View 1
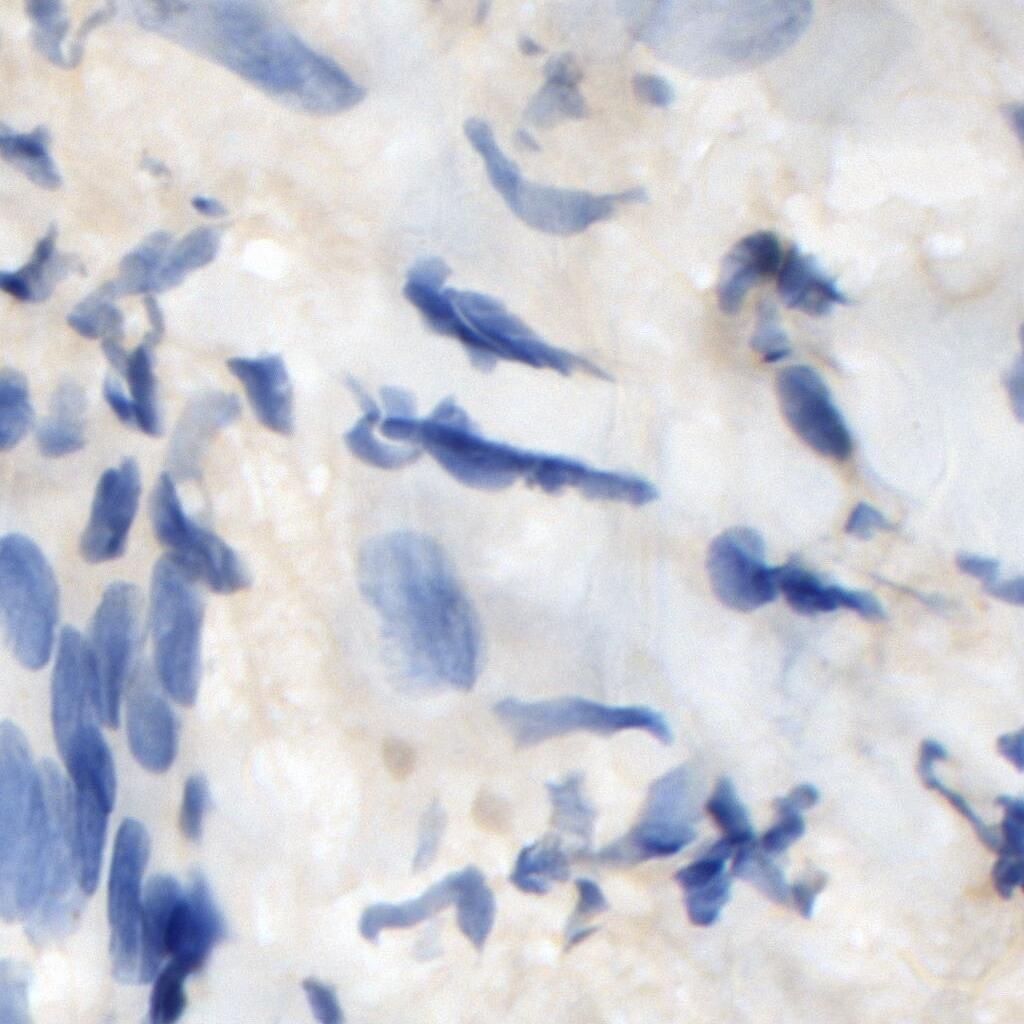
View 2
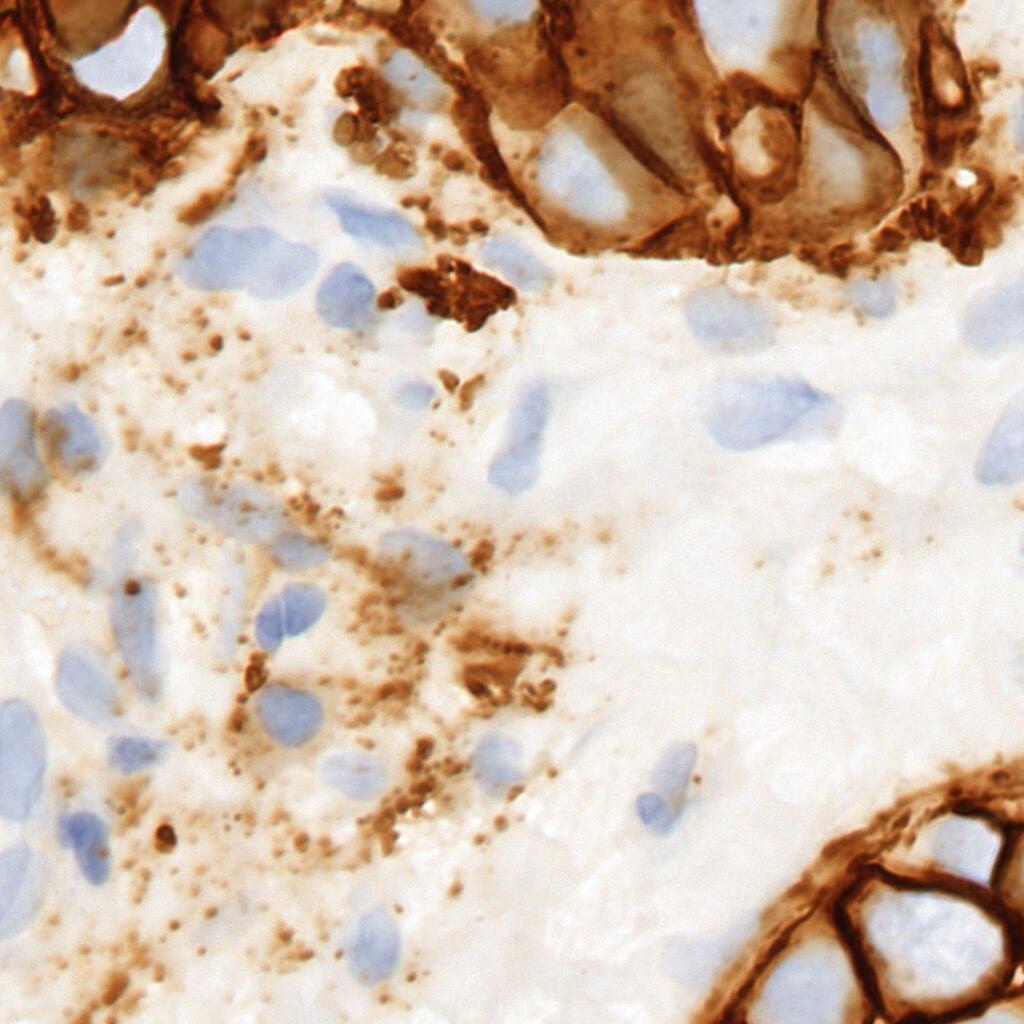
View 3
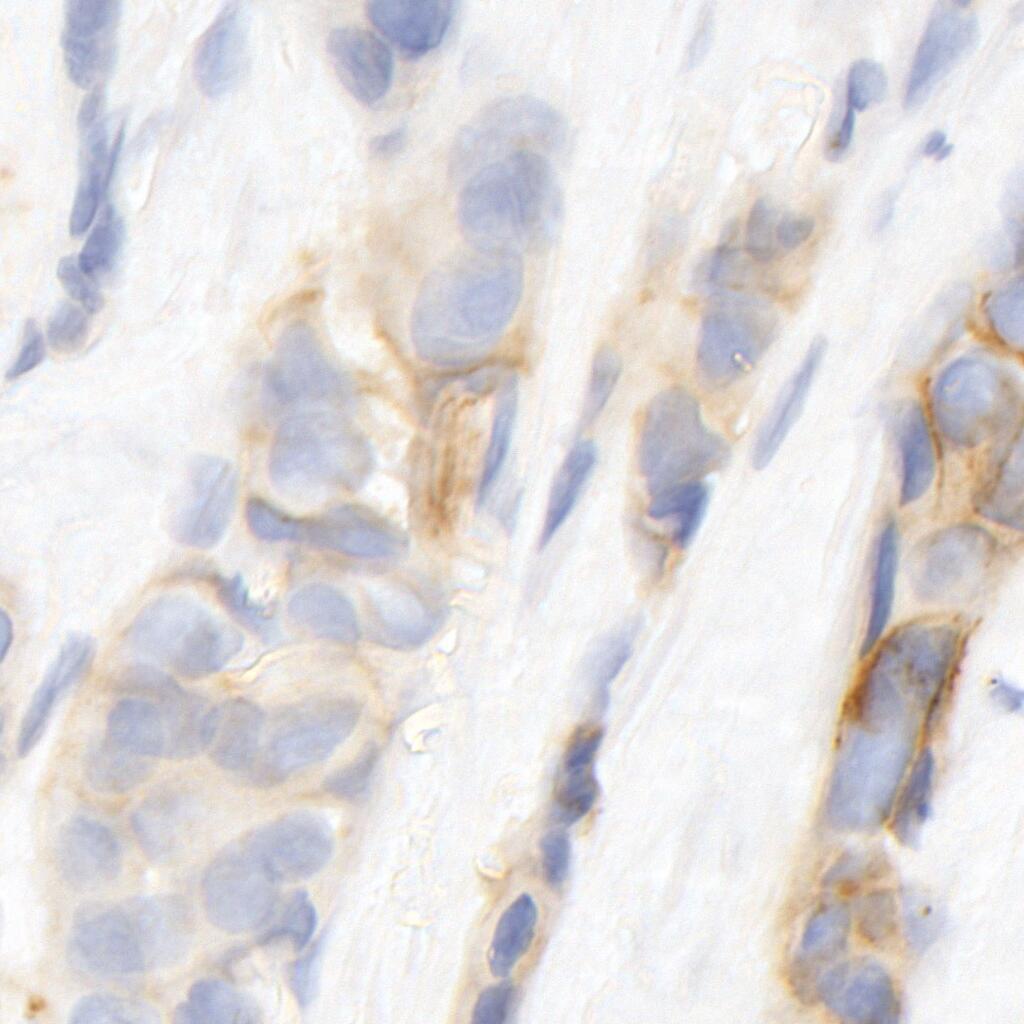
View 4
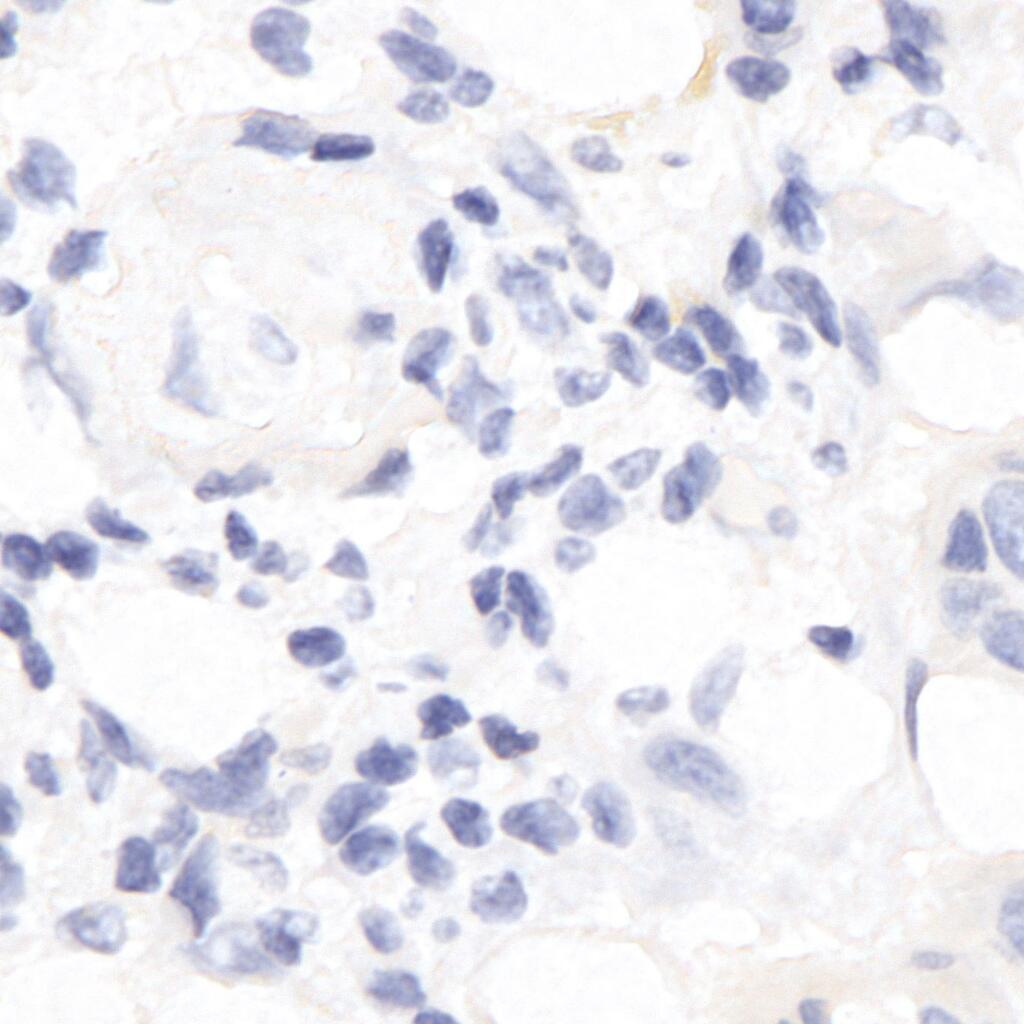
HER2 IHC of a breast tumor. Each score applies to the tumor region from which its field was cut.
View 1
Region's HER2 IHC score: 0
Interpretation: negative
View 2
HER2 score of the region: 3+
Interpretation: positive
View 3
Region's HER2 IHC score: 1+
Interpretation: negative
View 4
Region's HER2 IHC score: 0
Interpretation: negative